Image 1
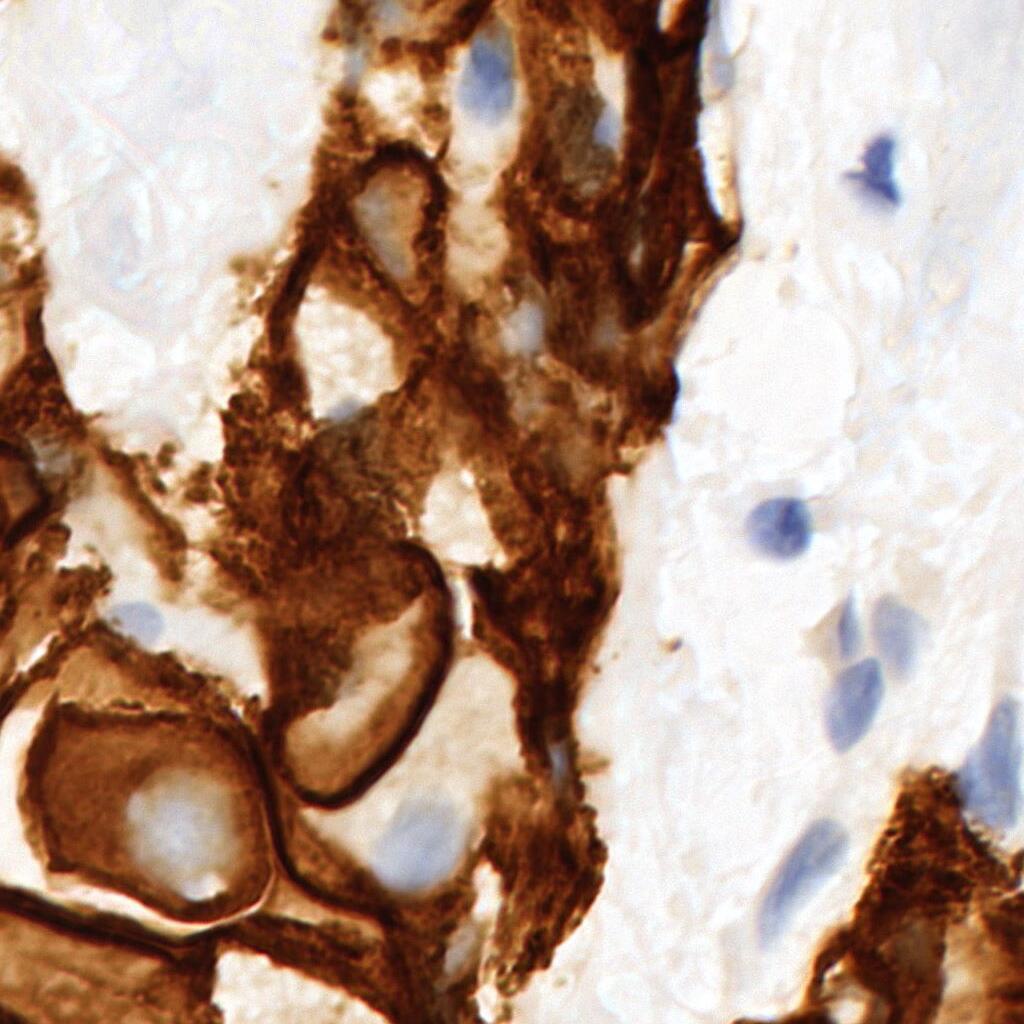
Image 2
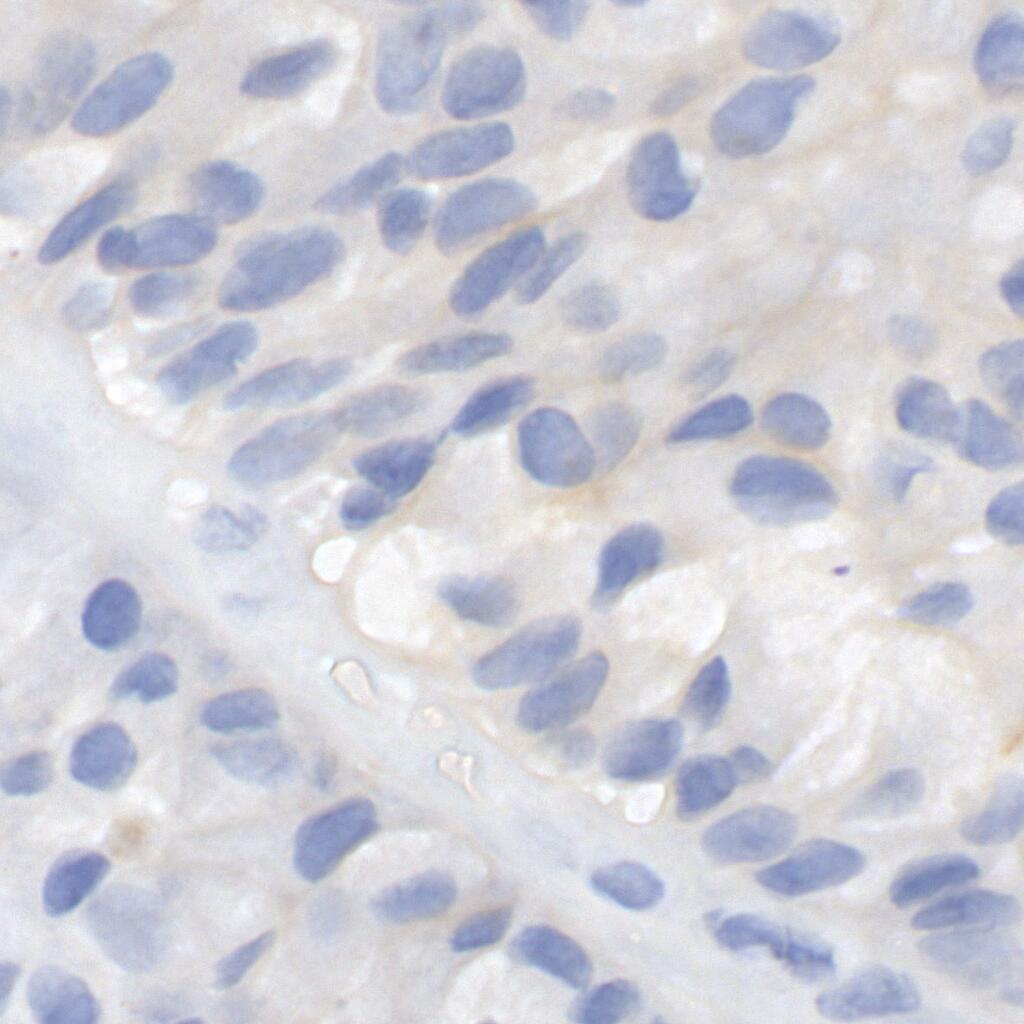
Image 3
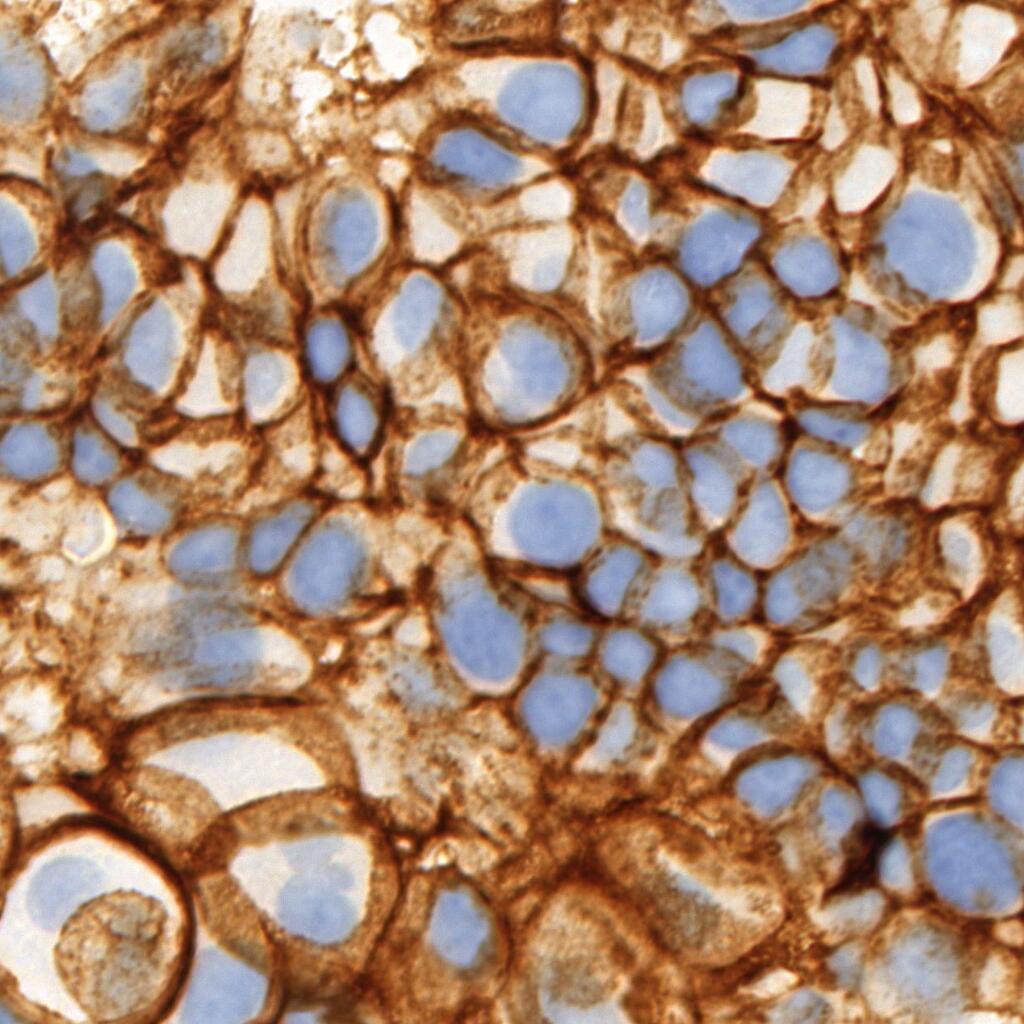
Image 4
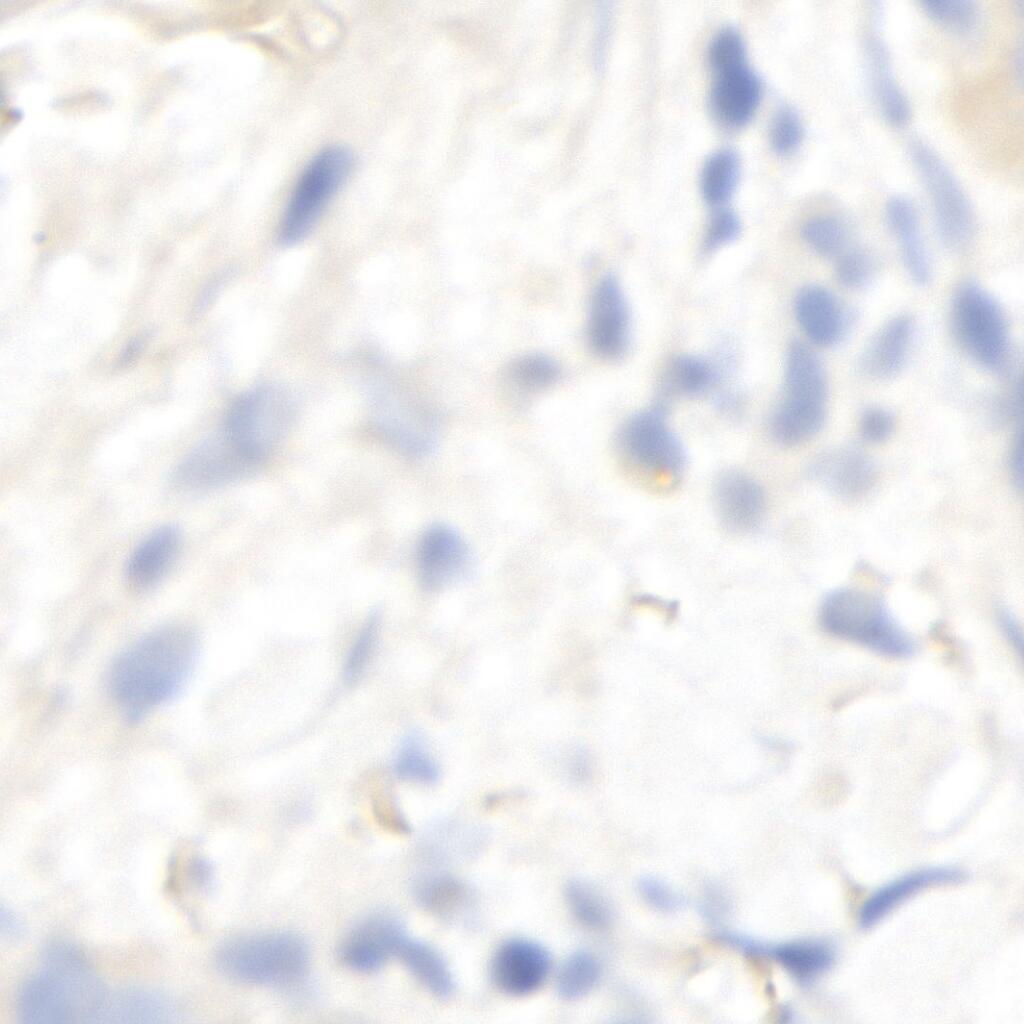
HER2 IHC of a breast tumor.
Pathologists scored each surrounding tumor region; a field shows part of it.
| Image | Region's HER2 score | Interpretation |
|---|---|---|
| 1 | 3+ | positive |
| 2 | 0 | negative |
| 3 | 3+ | positive |
| 4 | 0 | negative |